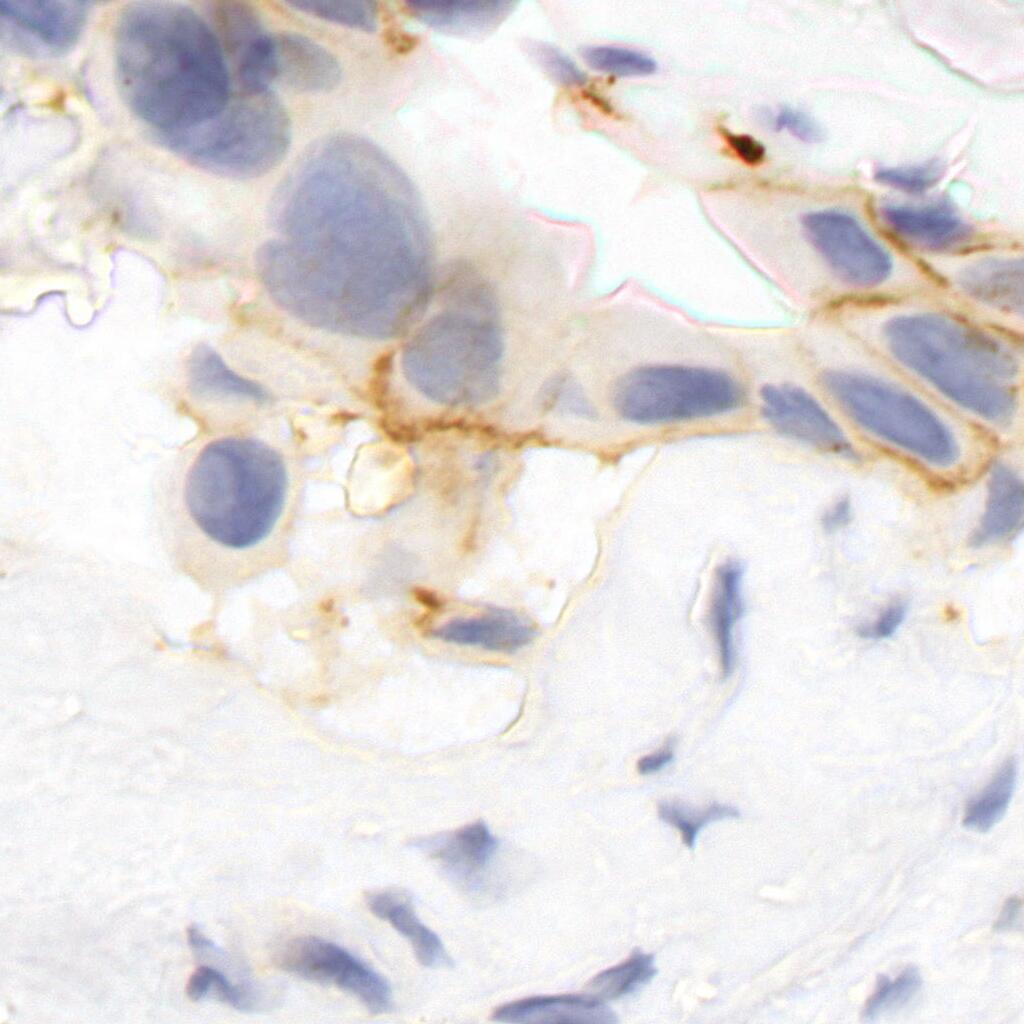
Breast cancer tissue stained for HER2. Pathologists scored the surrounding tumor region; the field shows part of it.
The region is negative for HER2 by immunohistochemistry (score 1+).